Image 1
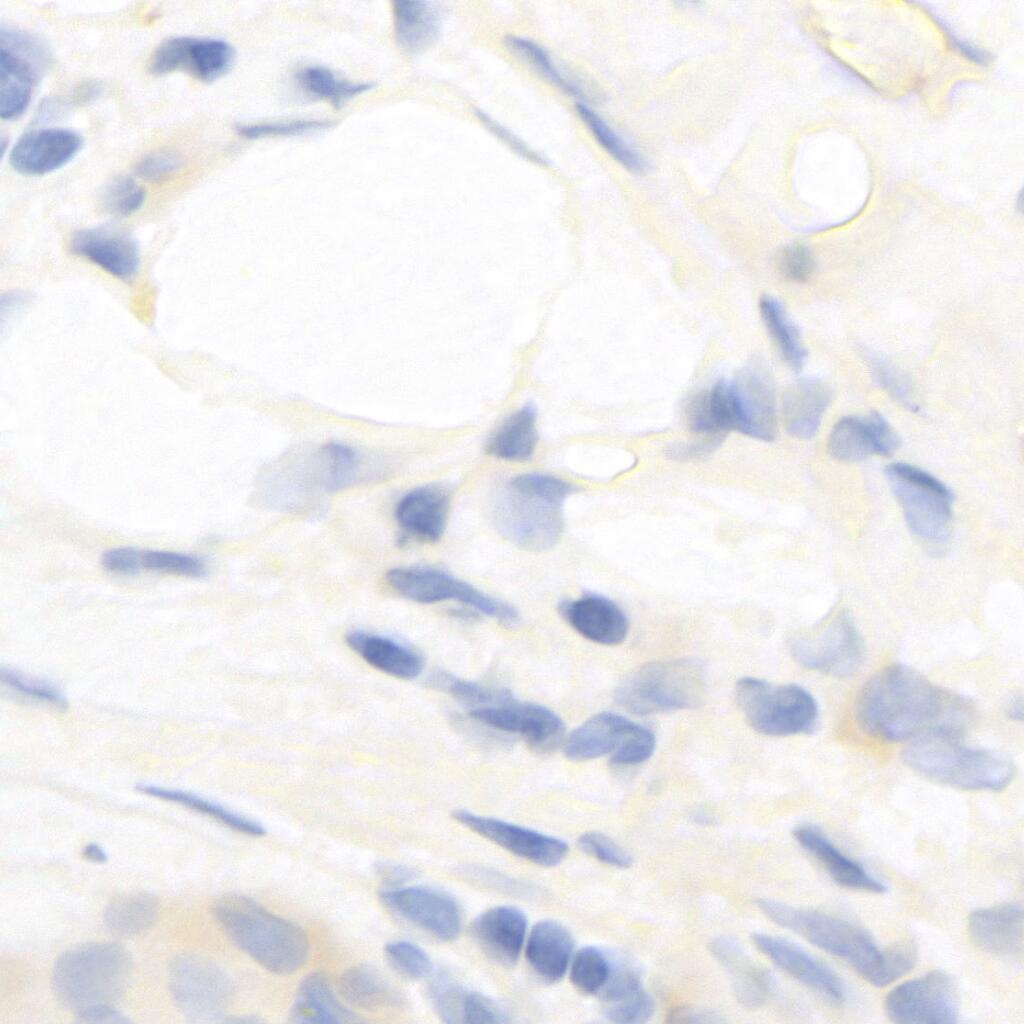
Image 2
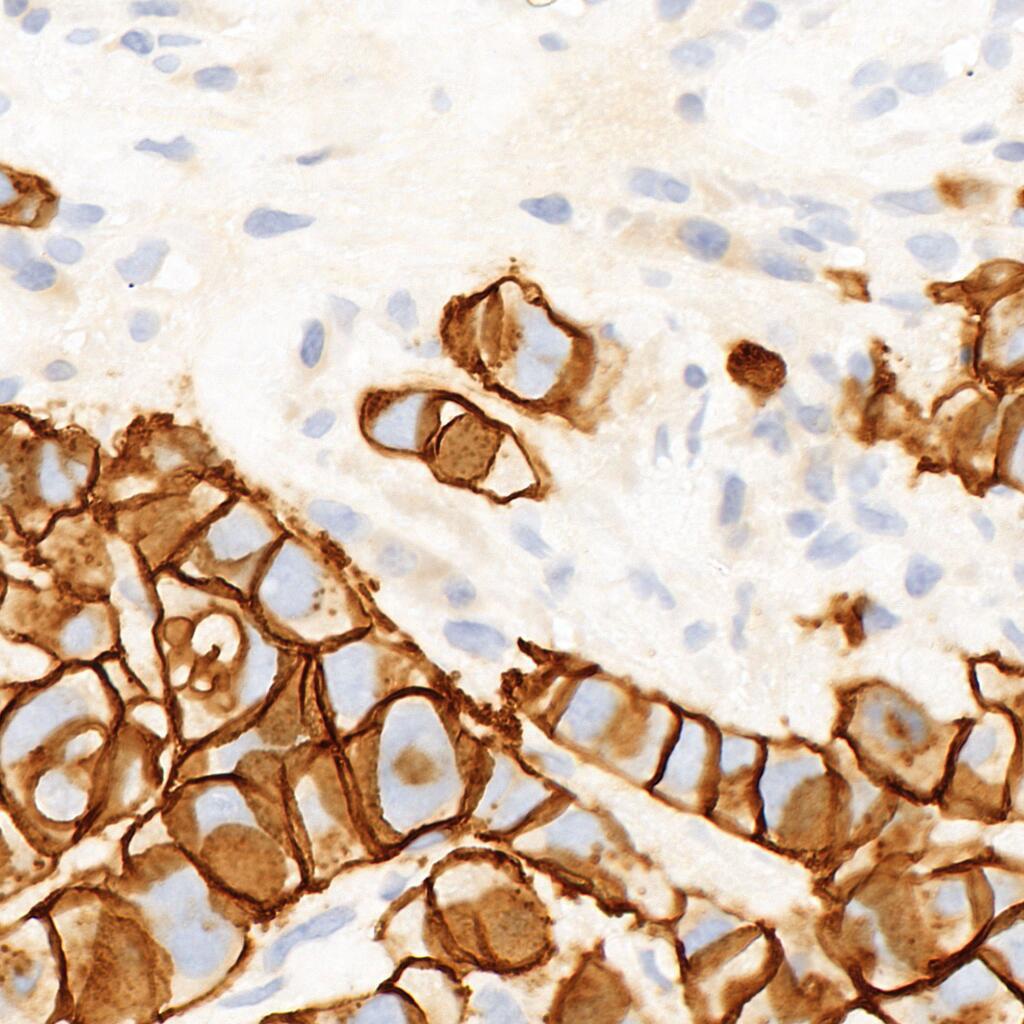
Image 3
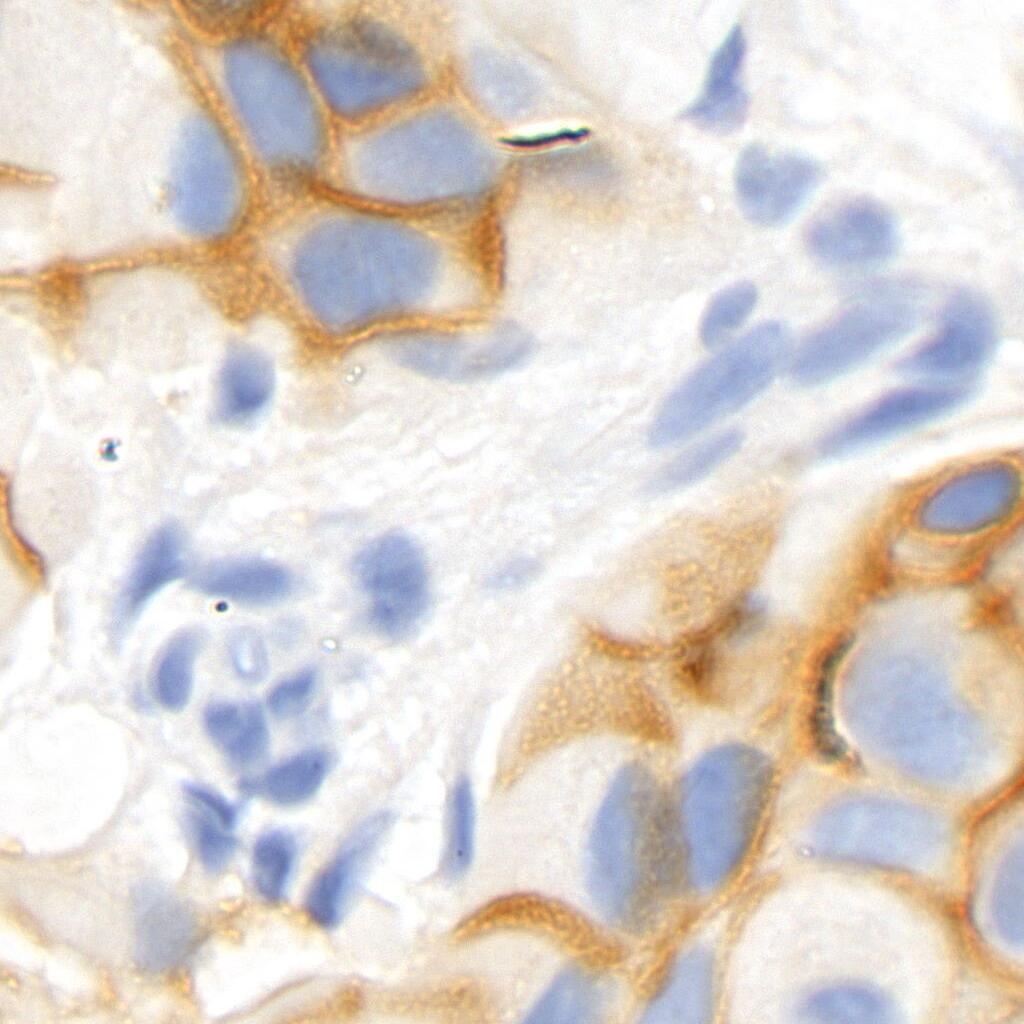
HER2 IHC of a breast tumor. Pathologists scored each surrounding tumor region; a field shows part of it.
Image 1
Region's HER2 IHC score: 0 (negative).
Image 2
Region's HER2 IHC score: 3+ (positive).
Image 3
The region is equivocal for HER2 by immunohistochemistry (score 2+).